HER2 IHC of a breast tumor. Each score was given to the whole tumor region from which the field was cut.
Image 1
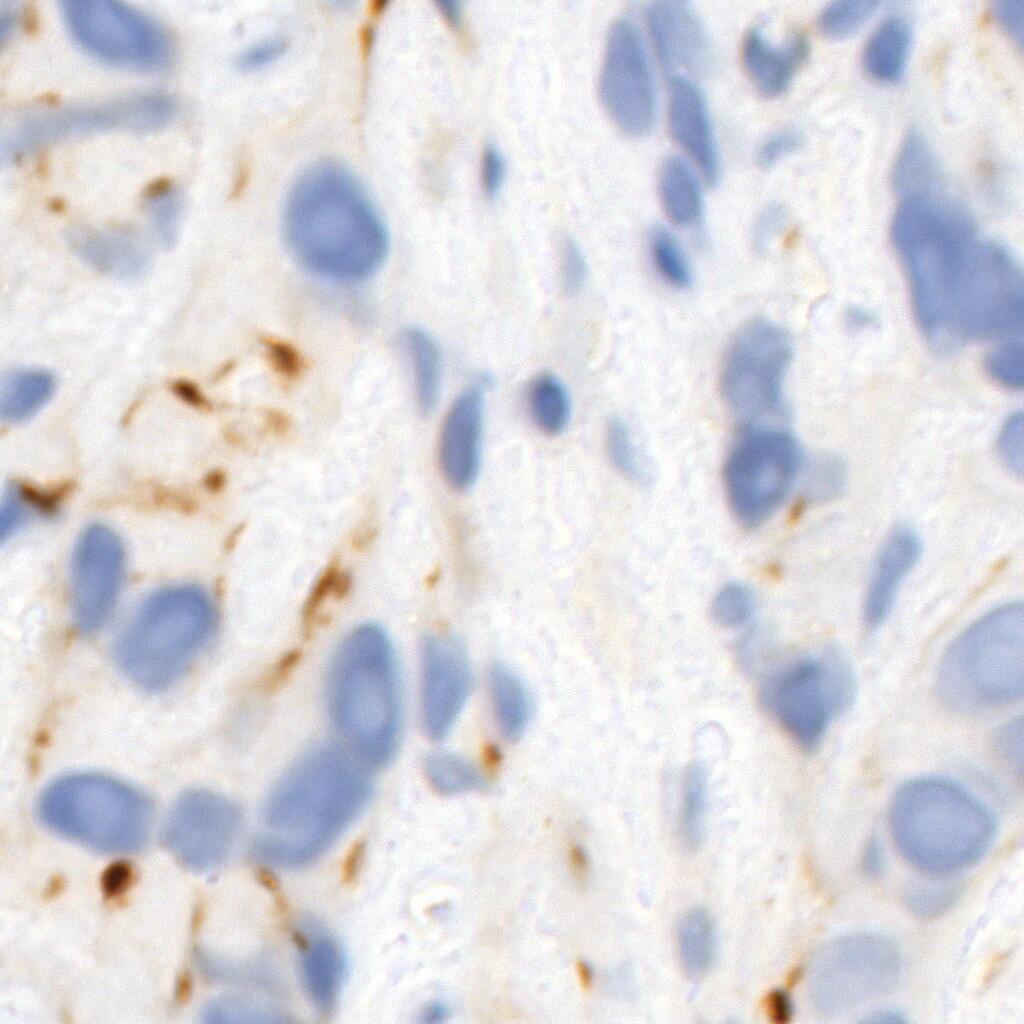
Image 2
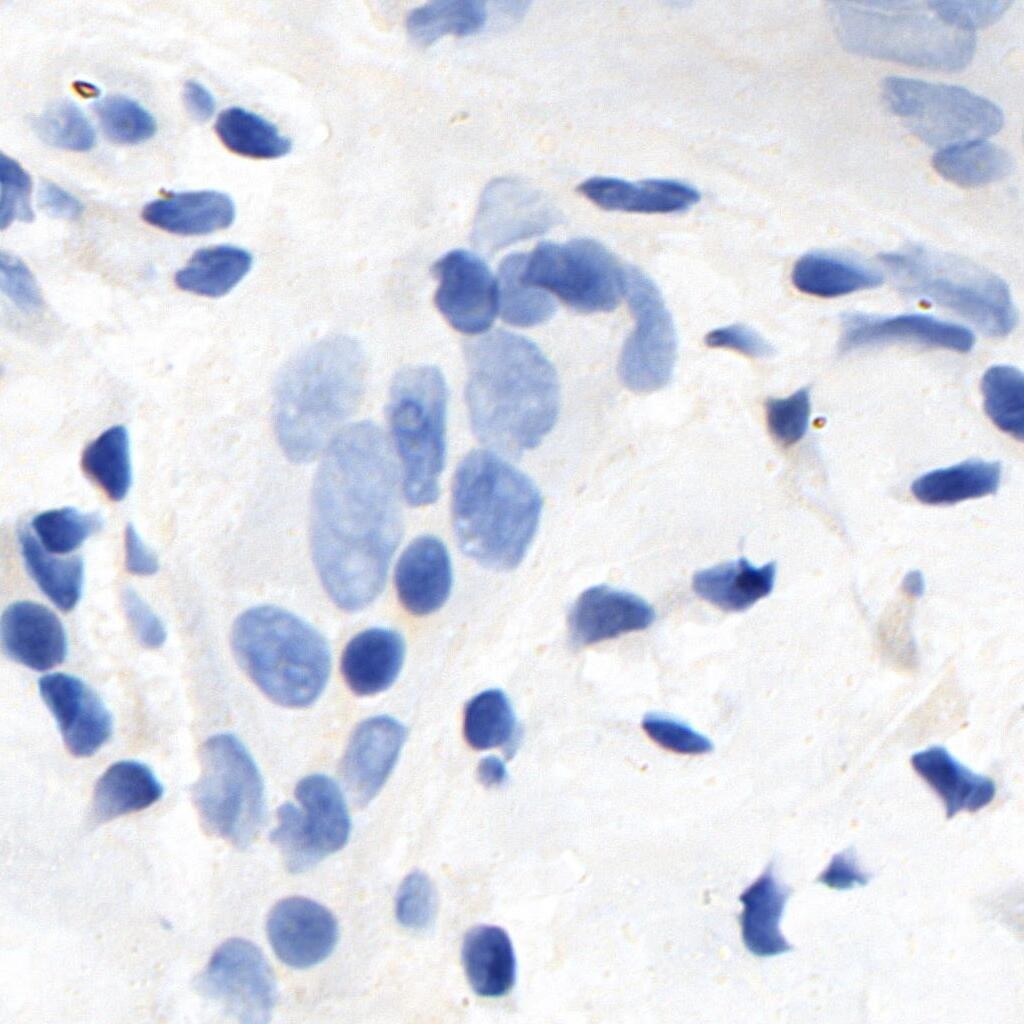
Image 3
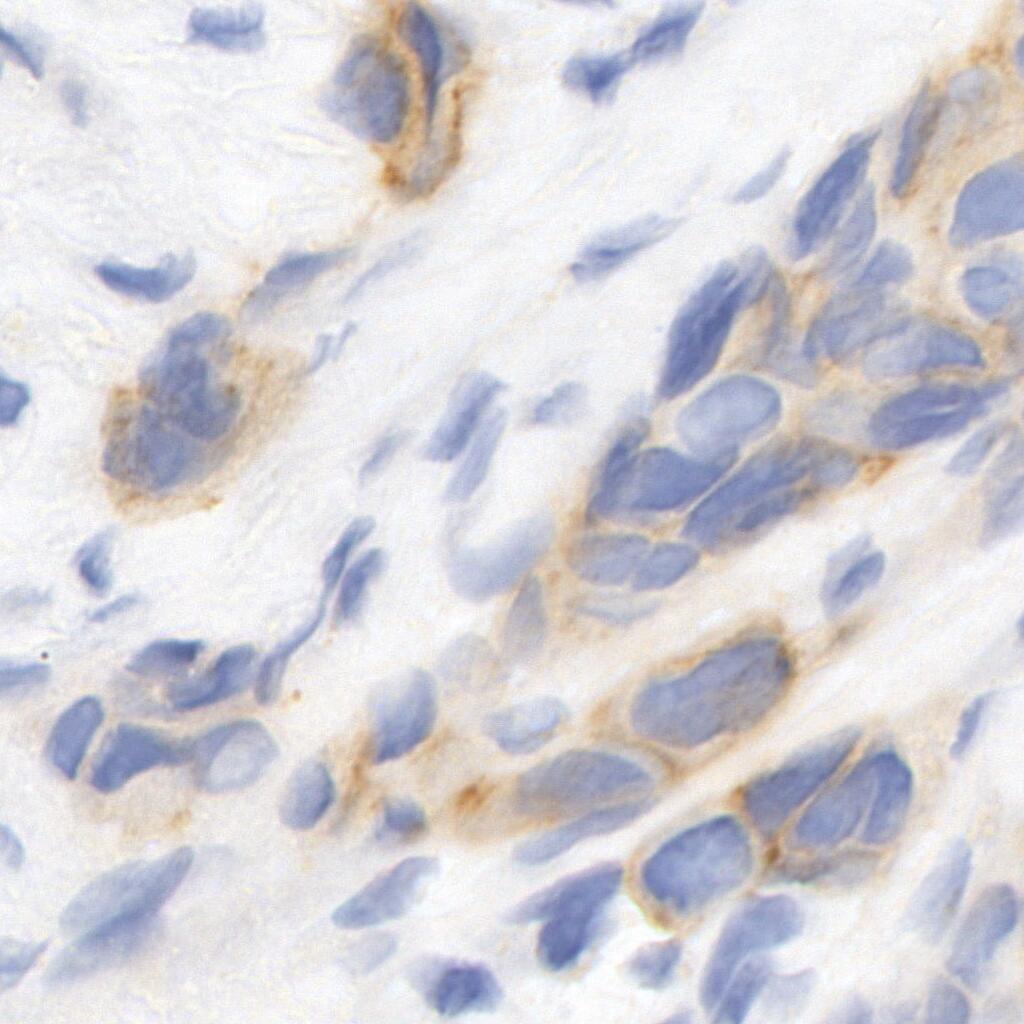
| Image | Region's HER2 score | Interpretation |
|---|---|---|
| 1 | 1+ | negative |
| 2 | 0 | negative |
| 3 | 1+ | negative |